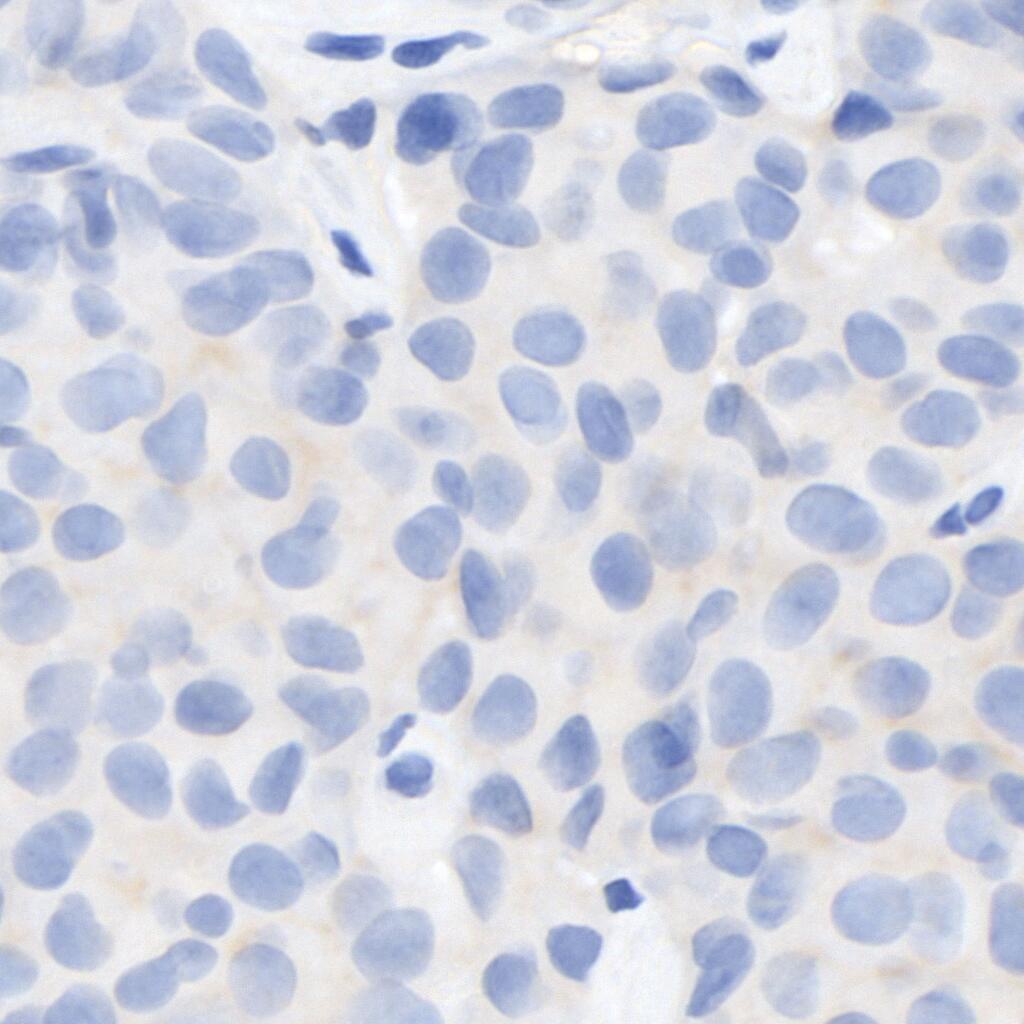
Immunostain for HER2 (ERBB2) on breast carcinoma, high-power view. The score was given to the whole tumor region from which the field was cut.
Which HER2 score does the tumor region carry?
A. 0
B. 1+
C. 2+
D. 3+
A. 0